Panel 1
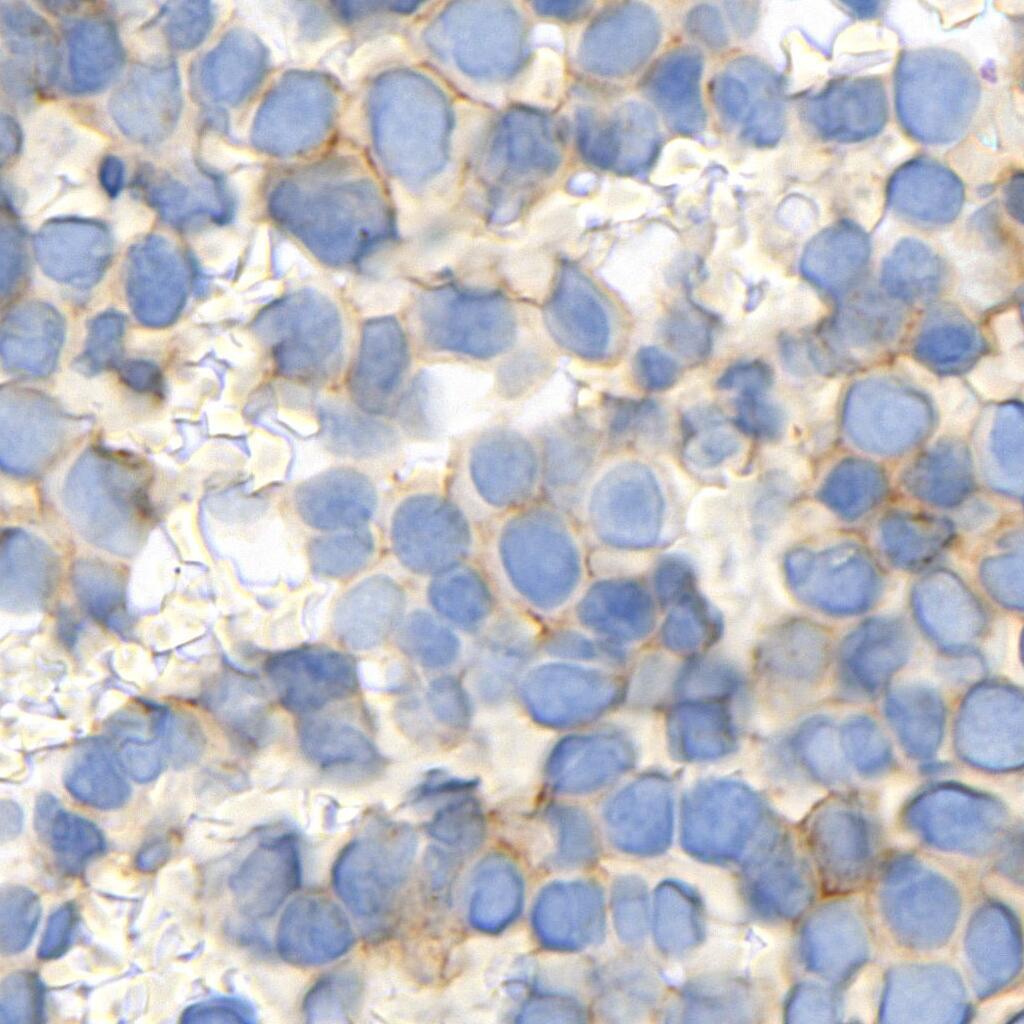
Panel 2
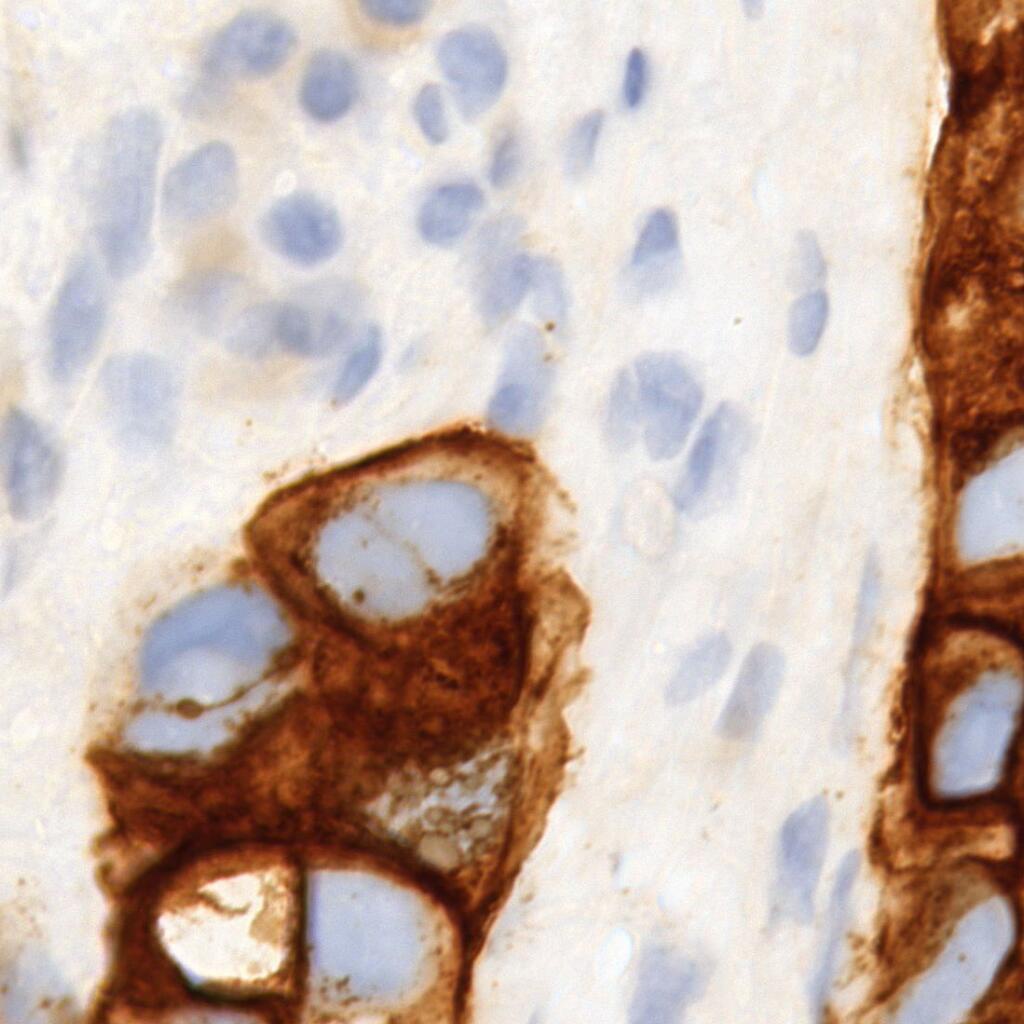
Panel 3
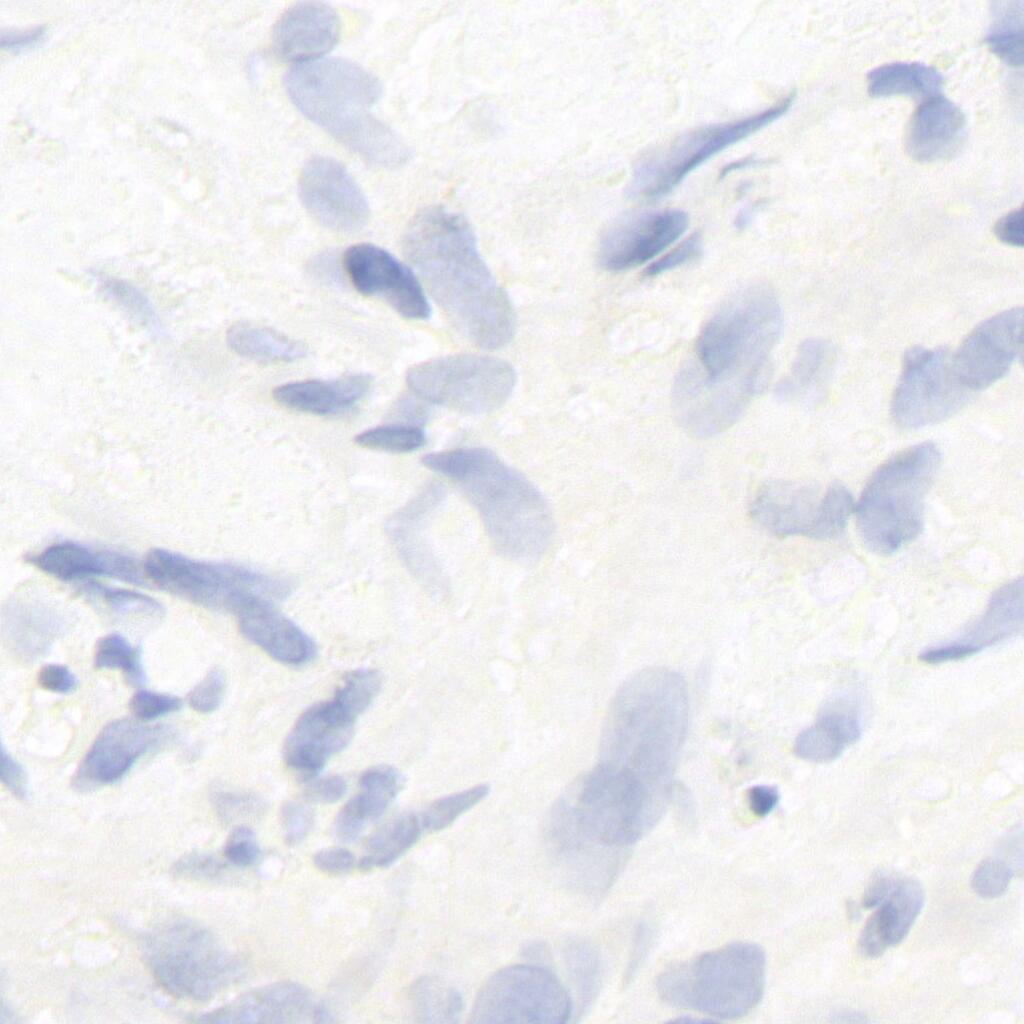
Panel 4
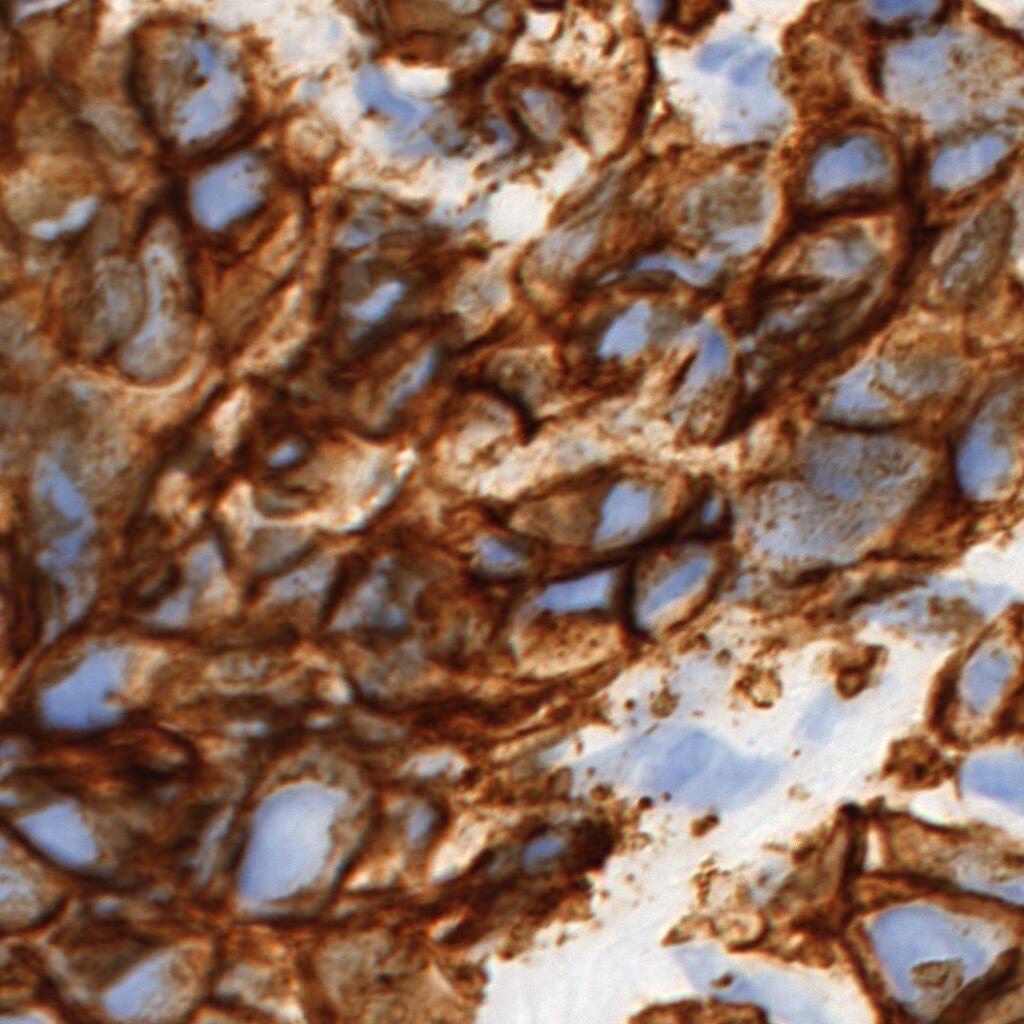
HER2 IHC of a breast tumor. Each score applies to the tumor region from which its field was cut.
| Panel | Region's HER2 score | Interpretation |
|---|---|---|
| 1 | 1+ | negative |
| 2 | 3+ | positive |
| 3 | 0 | negative |
| 4 | 3+ | positive |